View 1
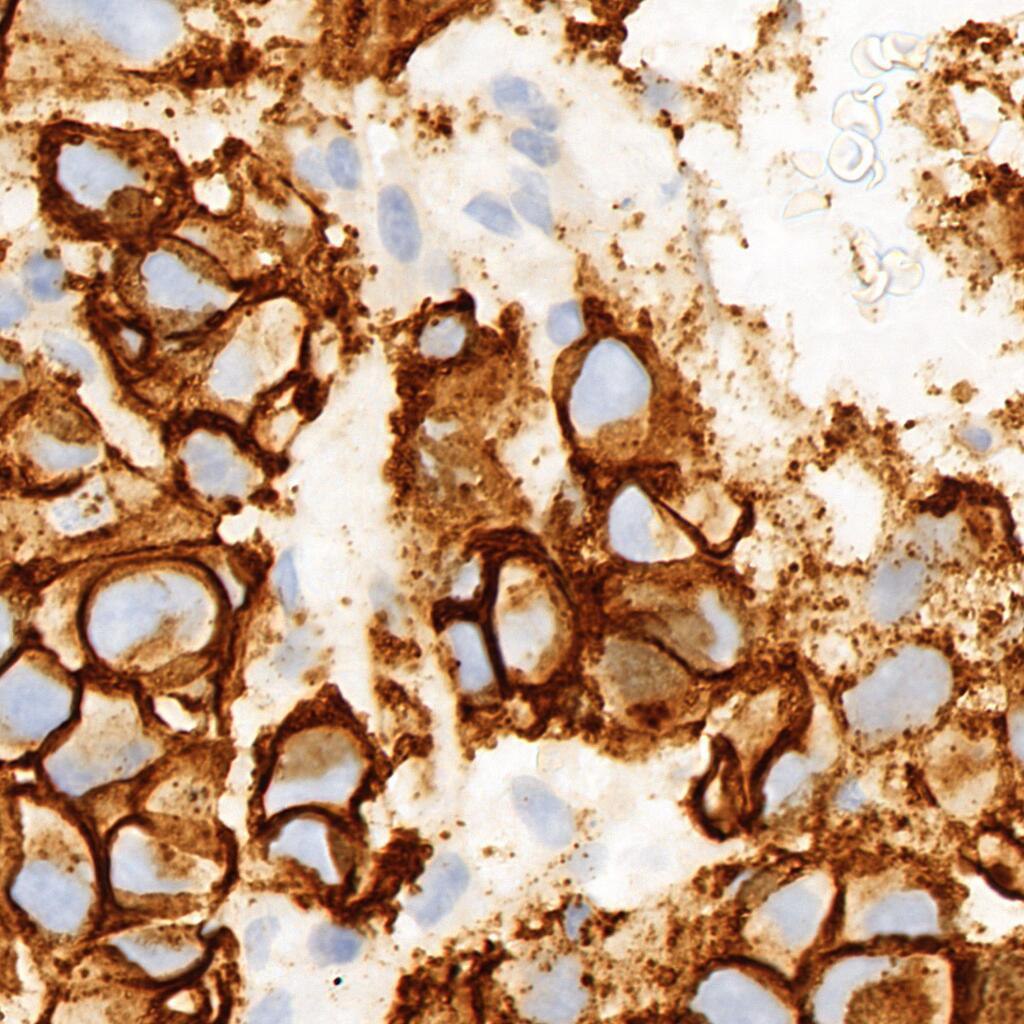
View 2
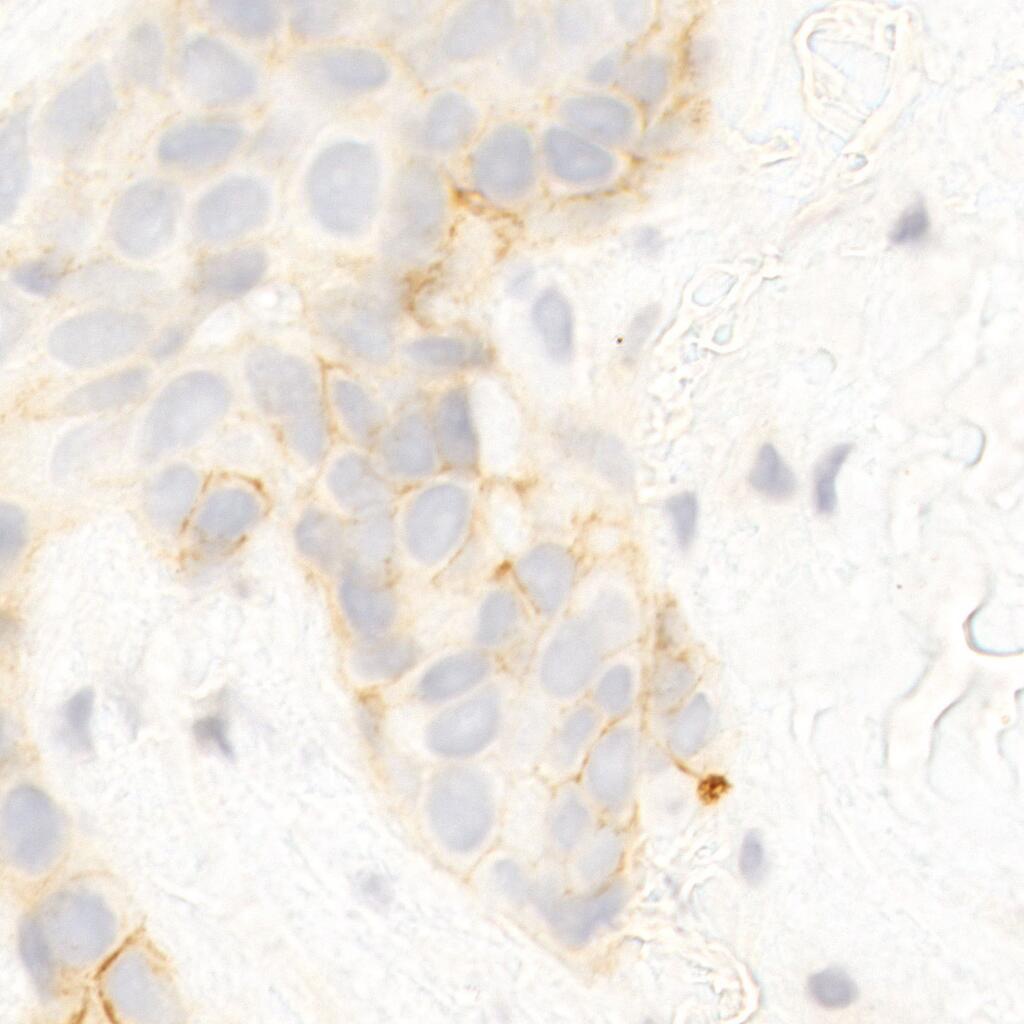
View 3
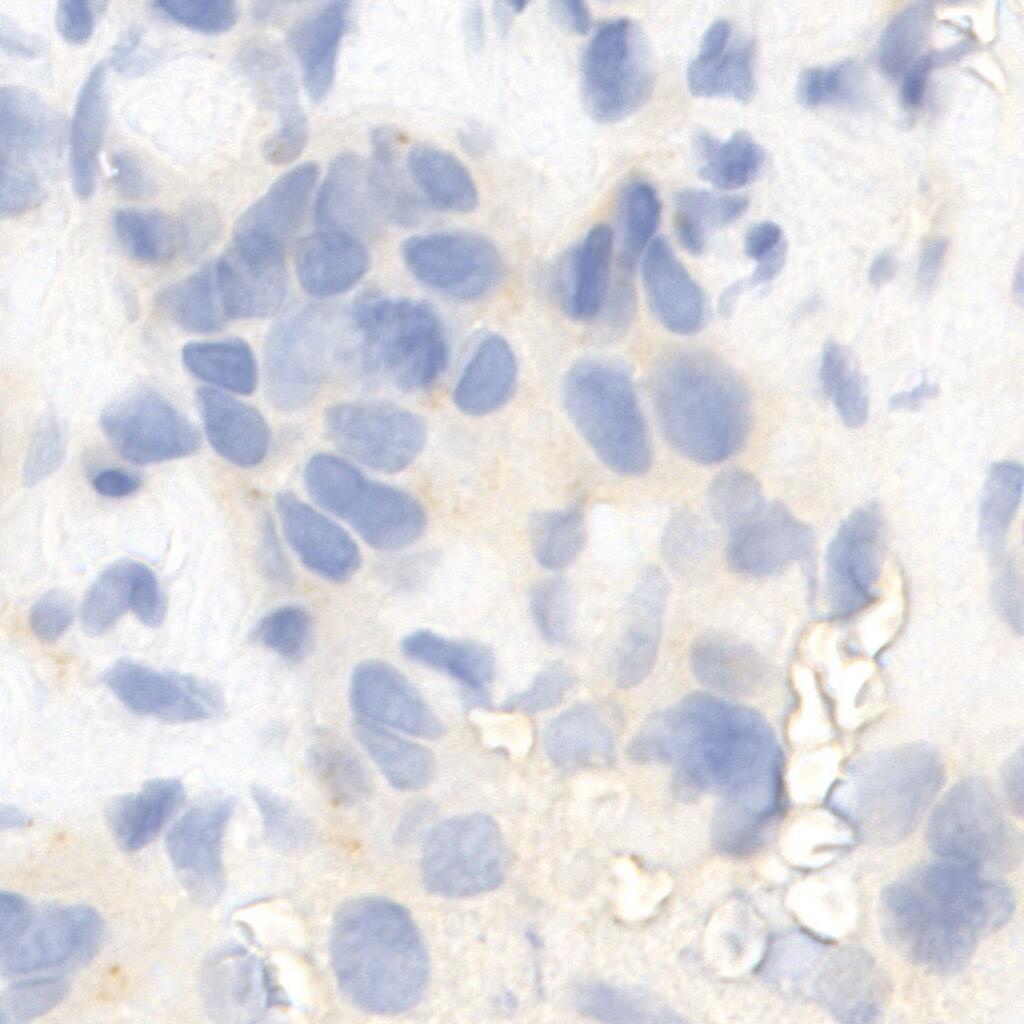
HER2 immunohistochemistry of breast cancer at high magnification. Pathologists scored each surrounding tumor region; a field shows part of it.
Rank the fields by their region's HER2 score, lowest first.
View 3 (0), View 2 (1+), View 1 (3+).
View 1: positive.
View 2: negative.
View 3: negative.